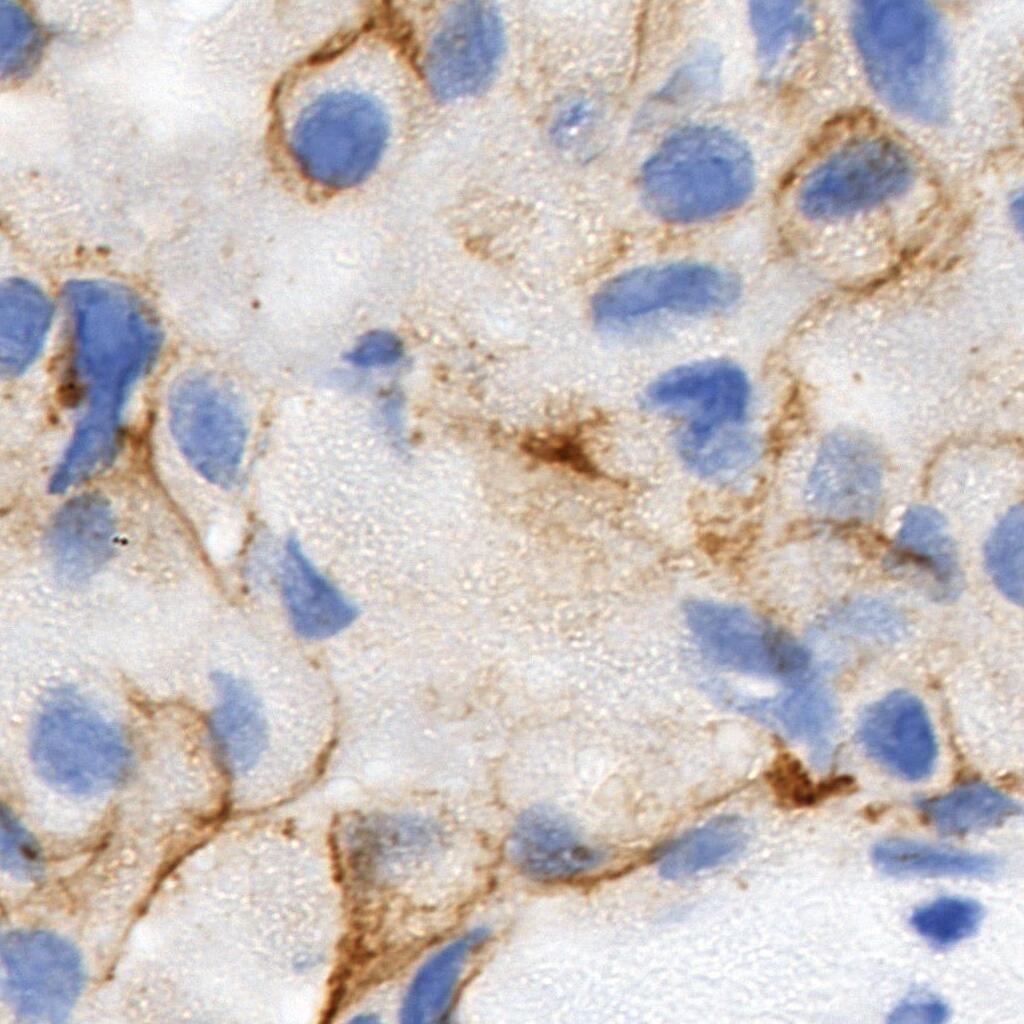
HER2 immunohistochemistry of breast cancer at high magnification.
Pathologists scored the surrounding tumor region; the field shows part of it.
Region's HER2 IHC score: 2+
Interpretation: equivocal